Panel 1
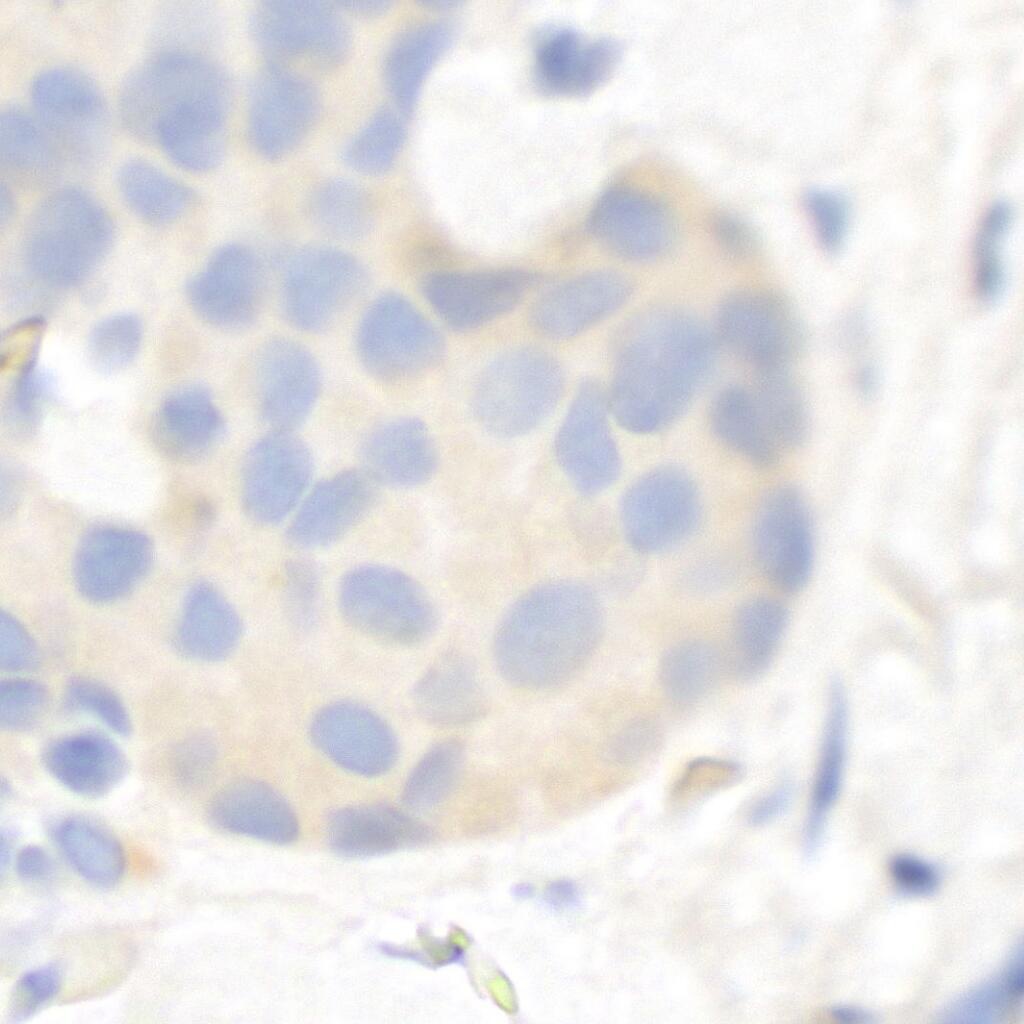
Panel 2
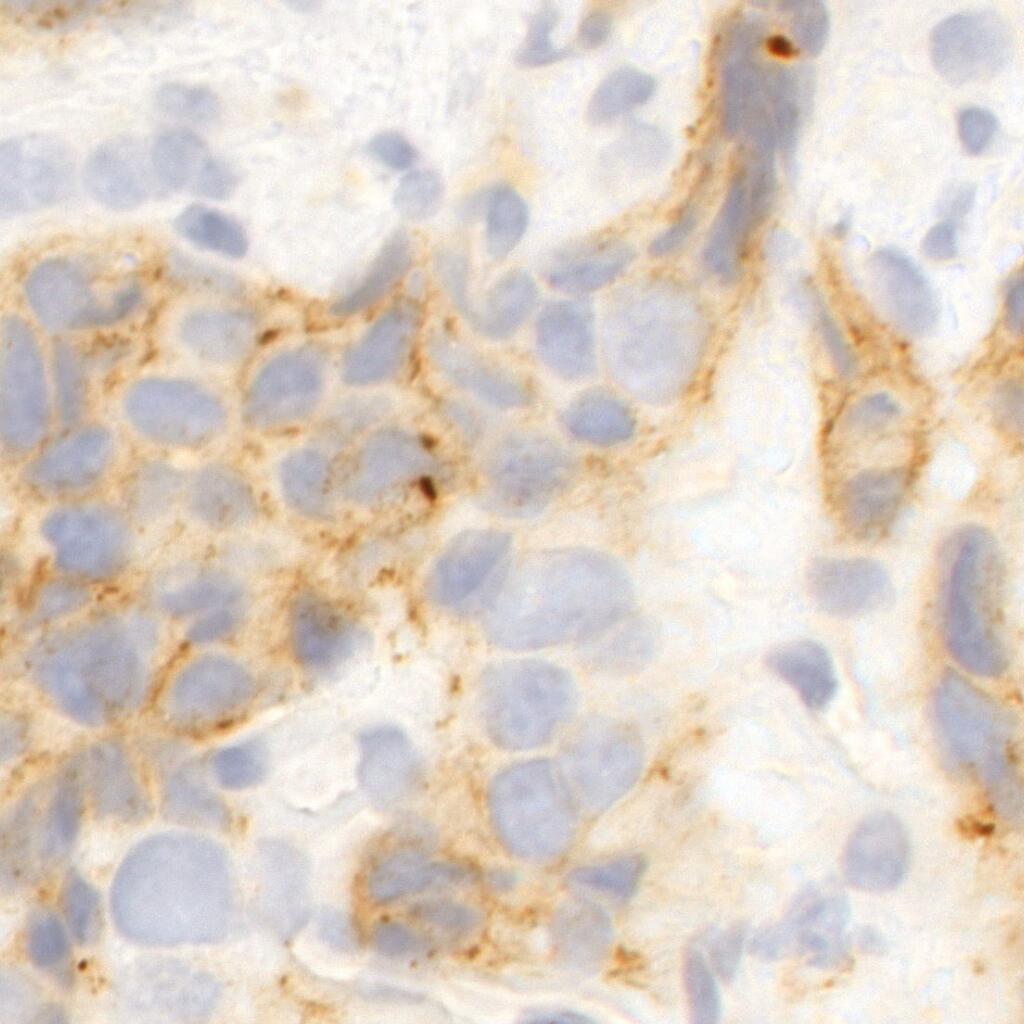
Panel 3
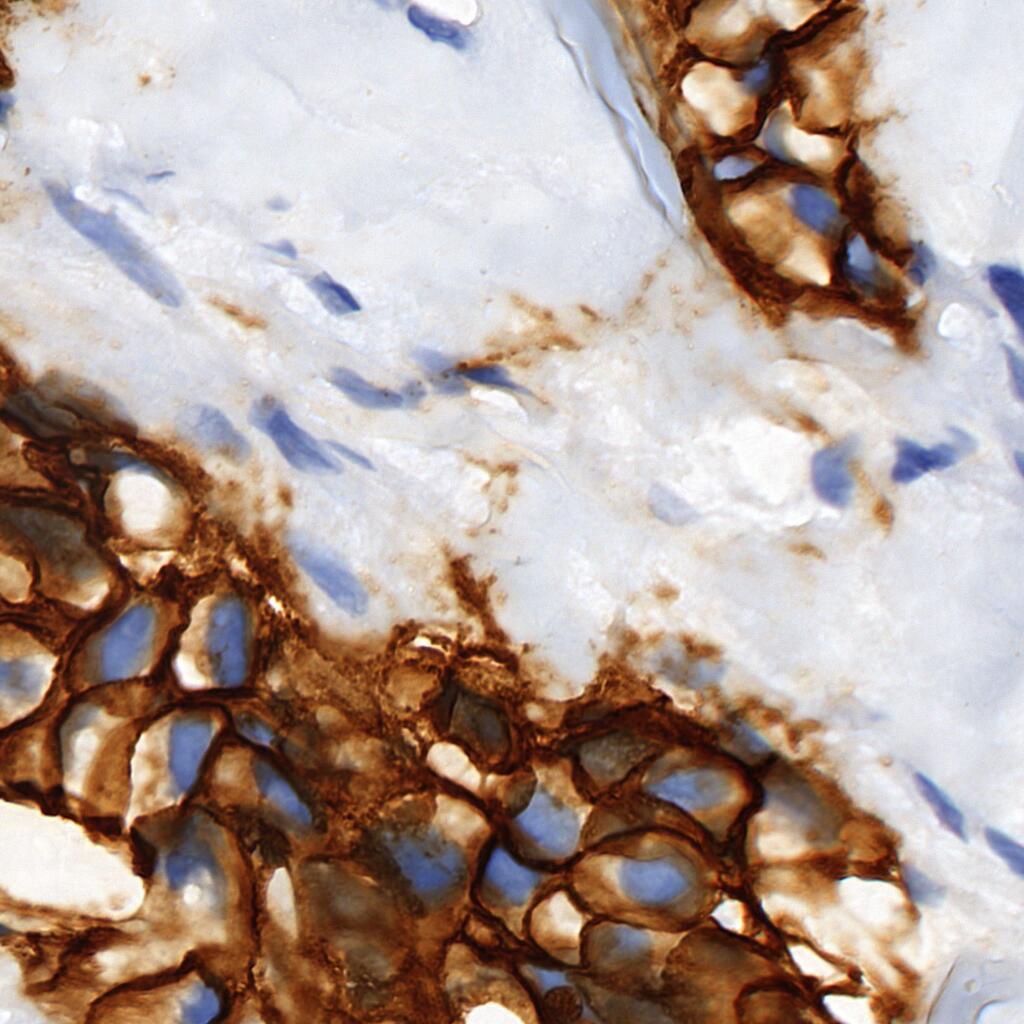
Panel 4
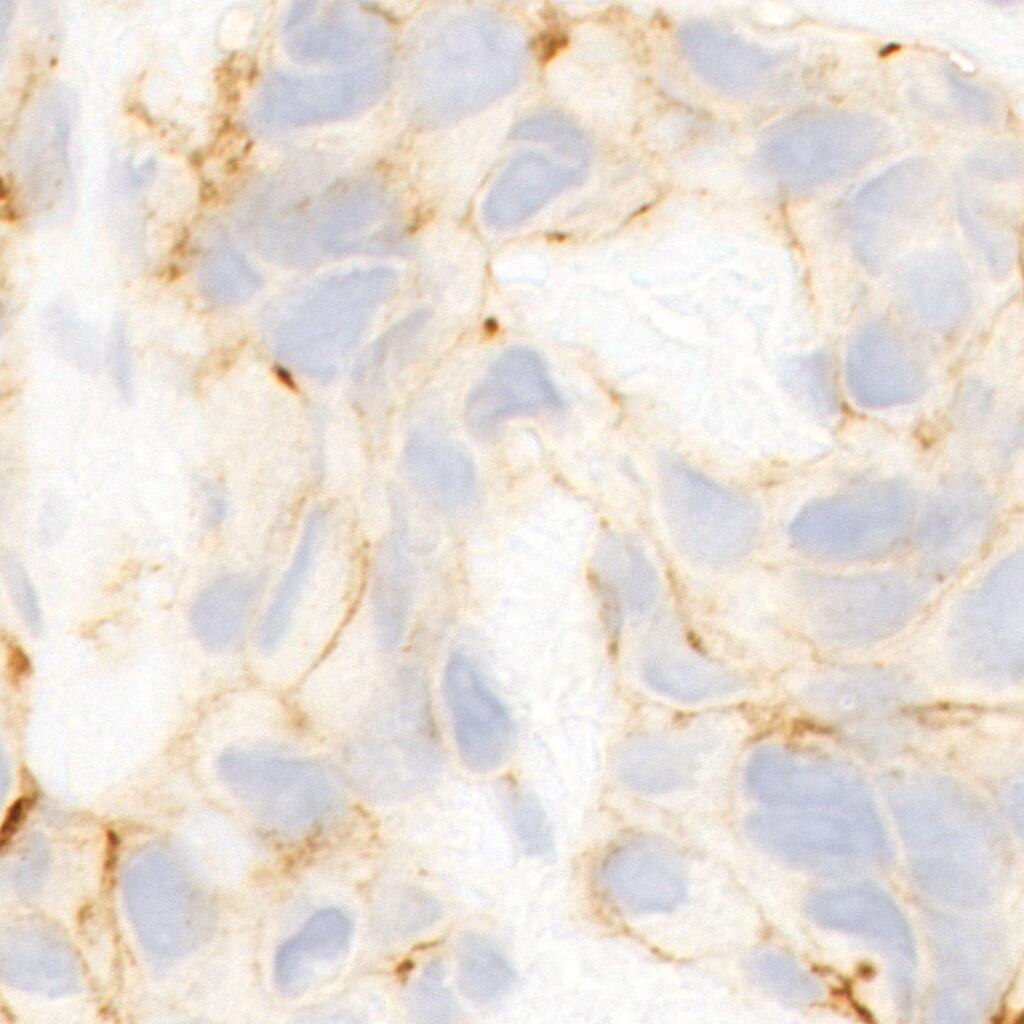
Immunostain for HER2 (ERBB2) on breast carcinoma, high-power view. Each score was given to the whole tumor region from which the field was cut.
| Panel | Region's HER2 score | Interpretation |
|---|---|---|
| 1 | 0 | negative |
| 2 | 1+ | negative |
| 3 | 3+ | positive |
| 4 | 1+ | negative |